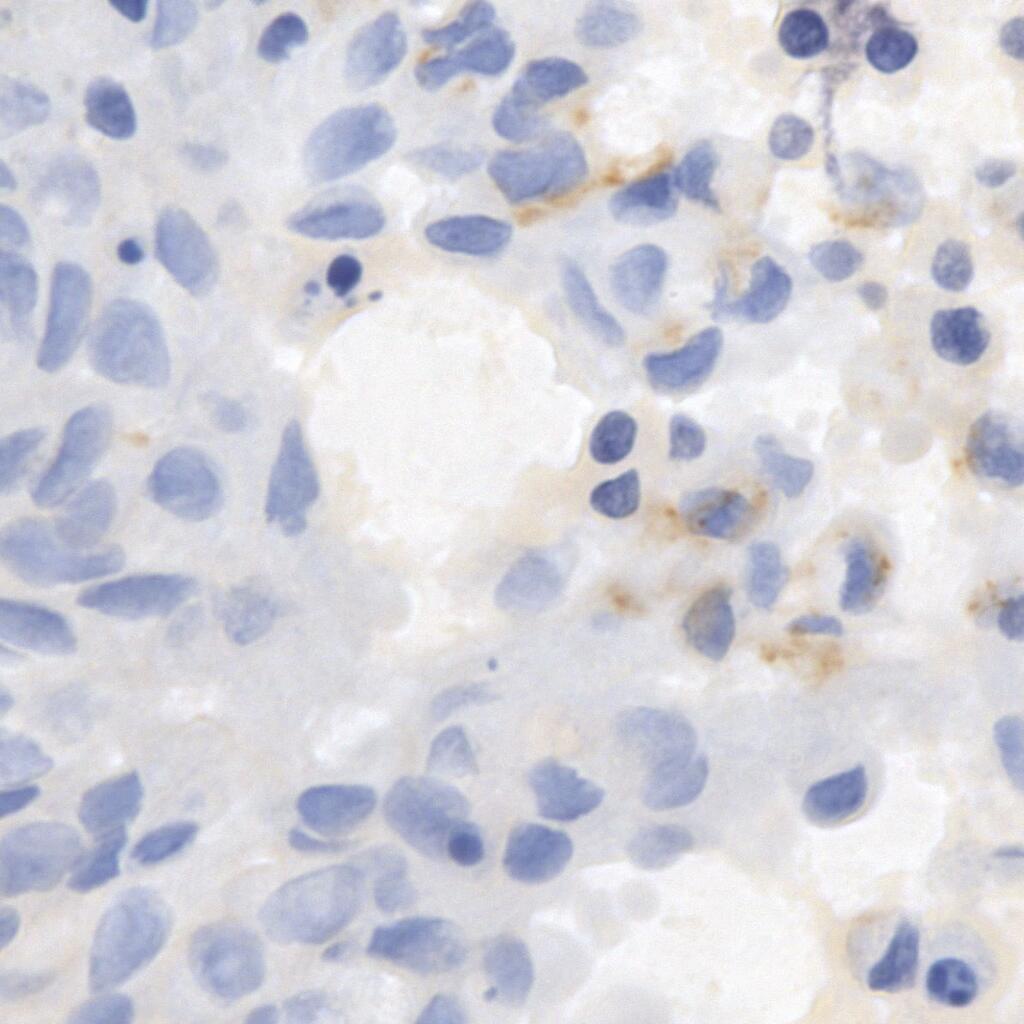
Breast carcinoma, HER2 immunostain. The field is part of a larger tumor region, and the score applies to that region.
IHC score of the tumor region: 0
Interpretation: negative